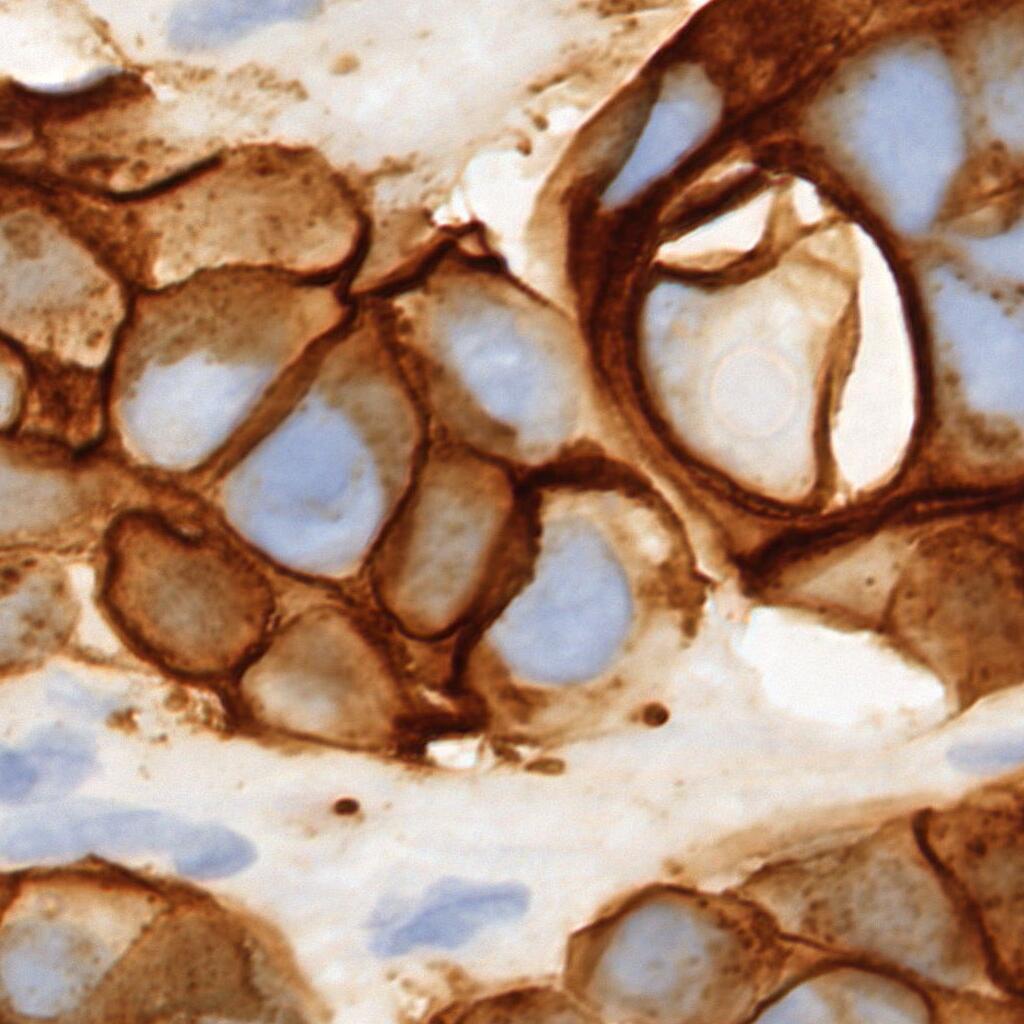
Breast cancer tissue stained for HER2.
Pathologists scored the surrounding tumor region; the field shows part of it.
{"region_her2_ihc_score": "3+", "interpretation": "positive"}